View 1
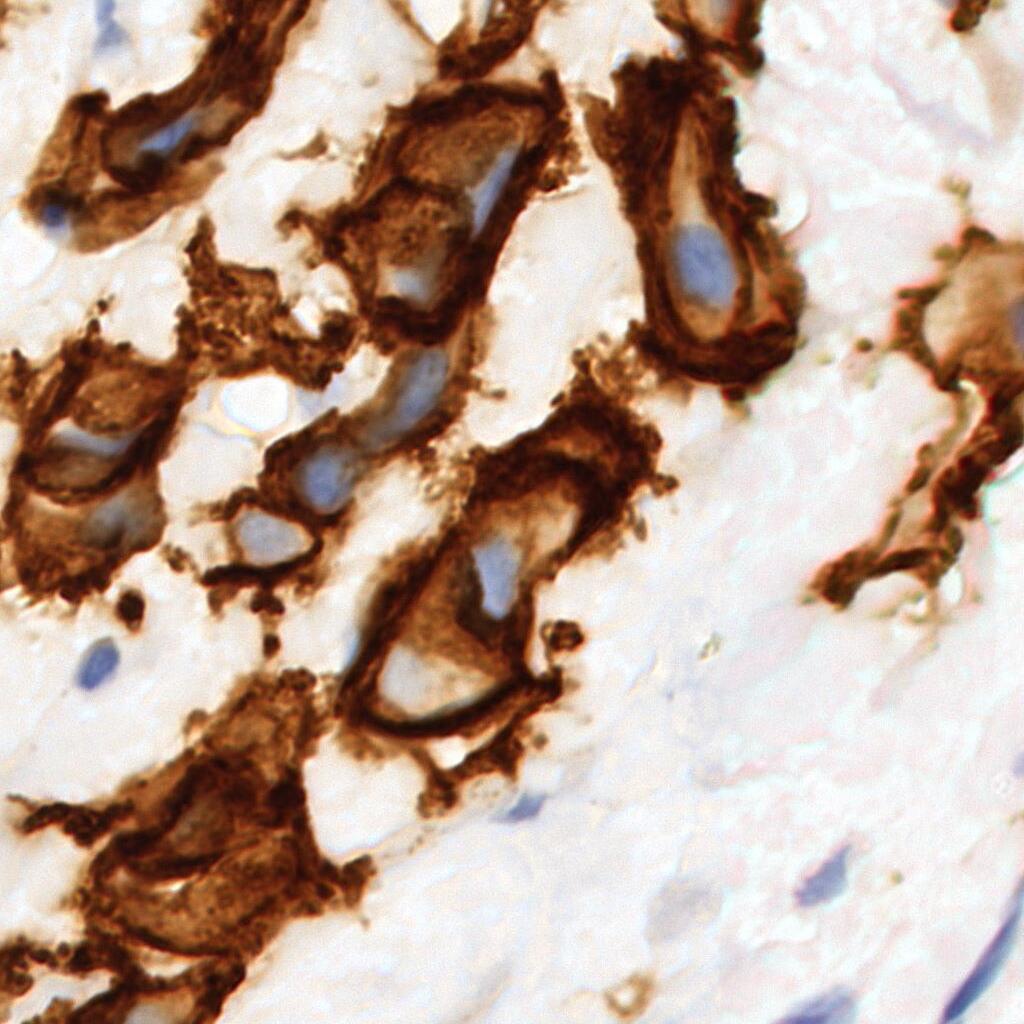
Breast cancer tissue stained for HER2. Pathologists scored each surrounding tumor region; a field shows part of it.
{"region_her2_ihc_score": "3+", "interpretation": "positive"}
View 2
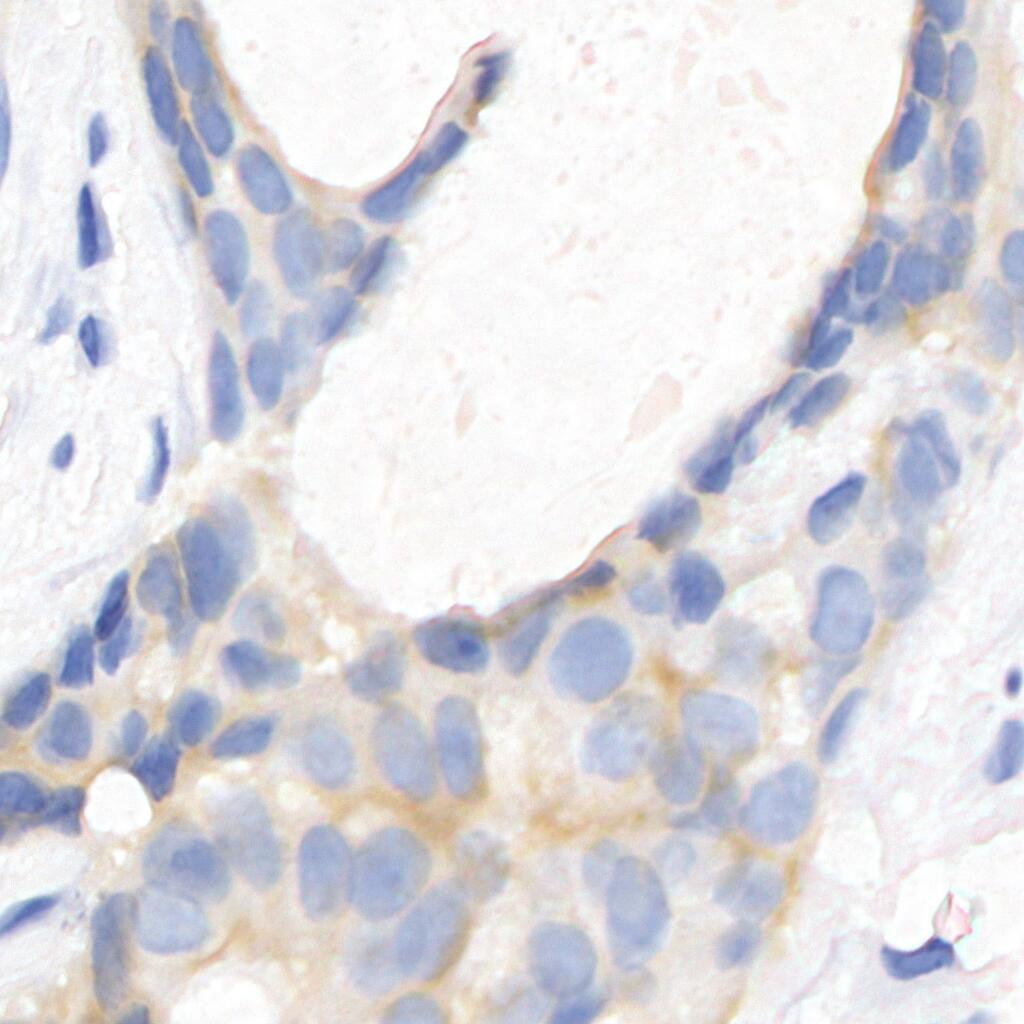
{"region_her2_ihc_score": "1+", "interpretation": "negative"}
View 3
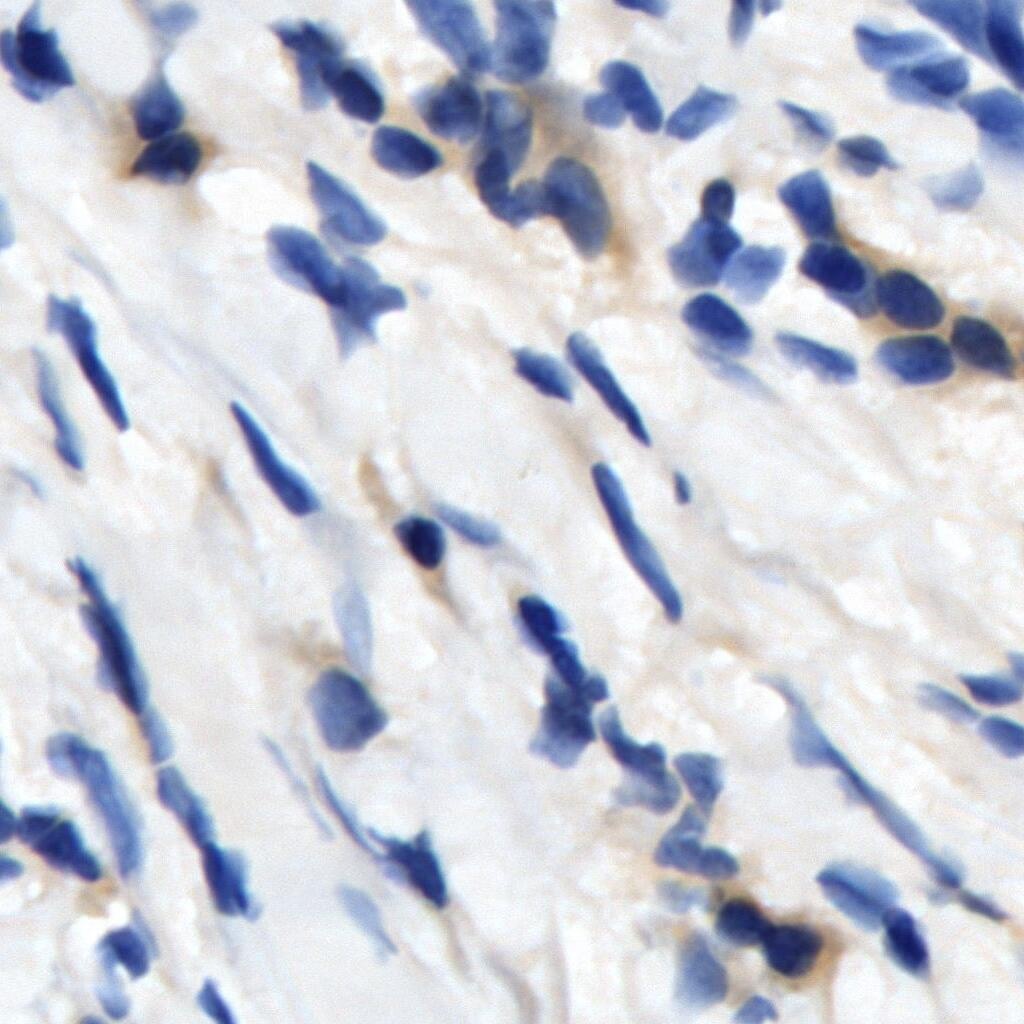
{"region_her2_score": "0", "interpretation": "negative"}